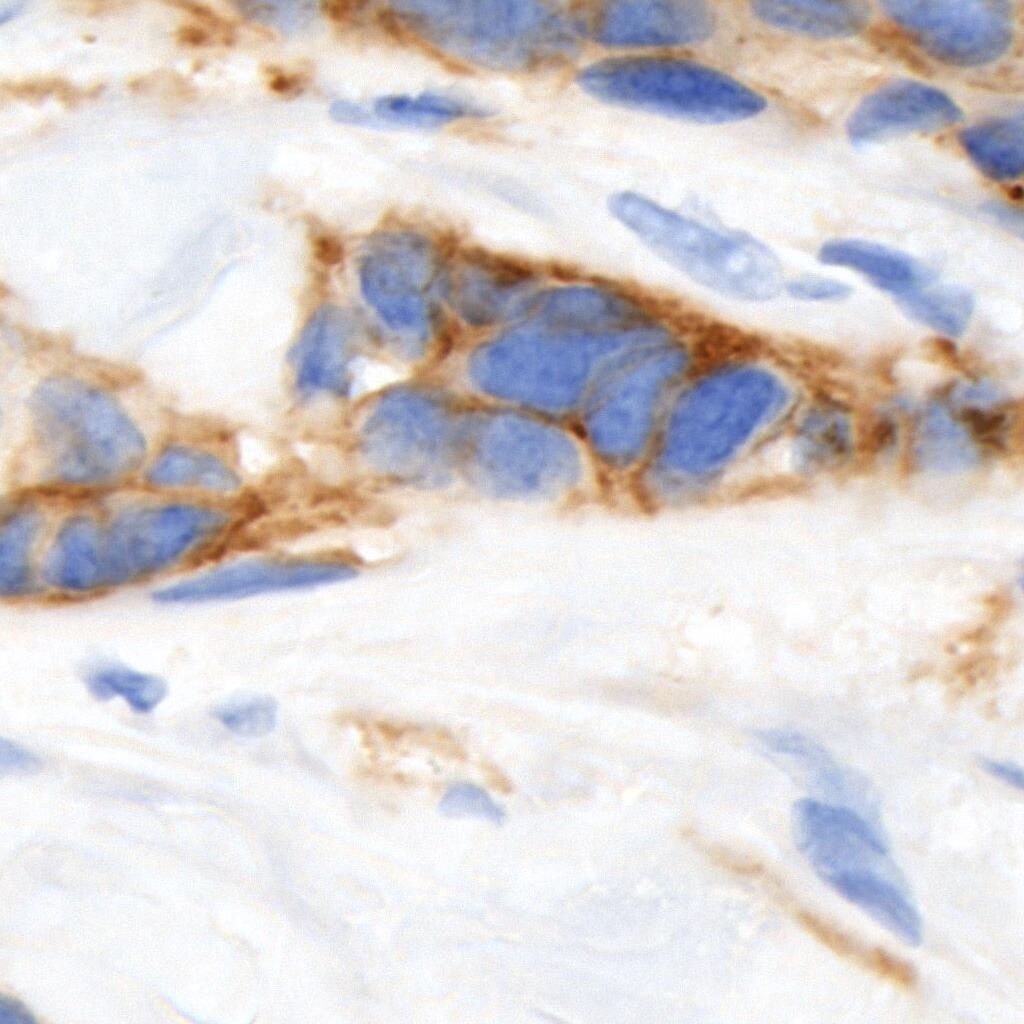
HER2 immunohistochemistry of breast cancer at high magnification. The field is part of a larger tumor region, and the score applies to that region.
The region scores 2+, which is equivocal.